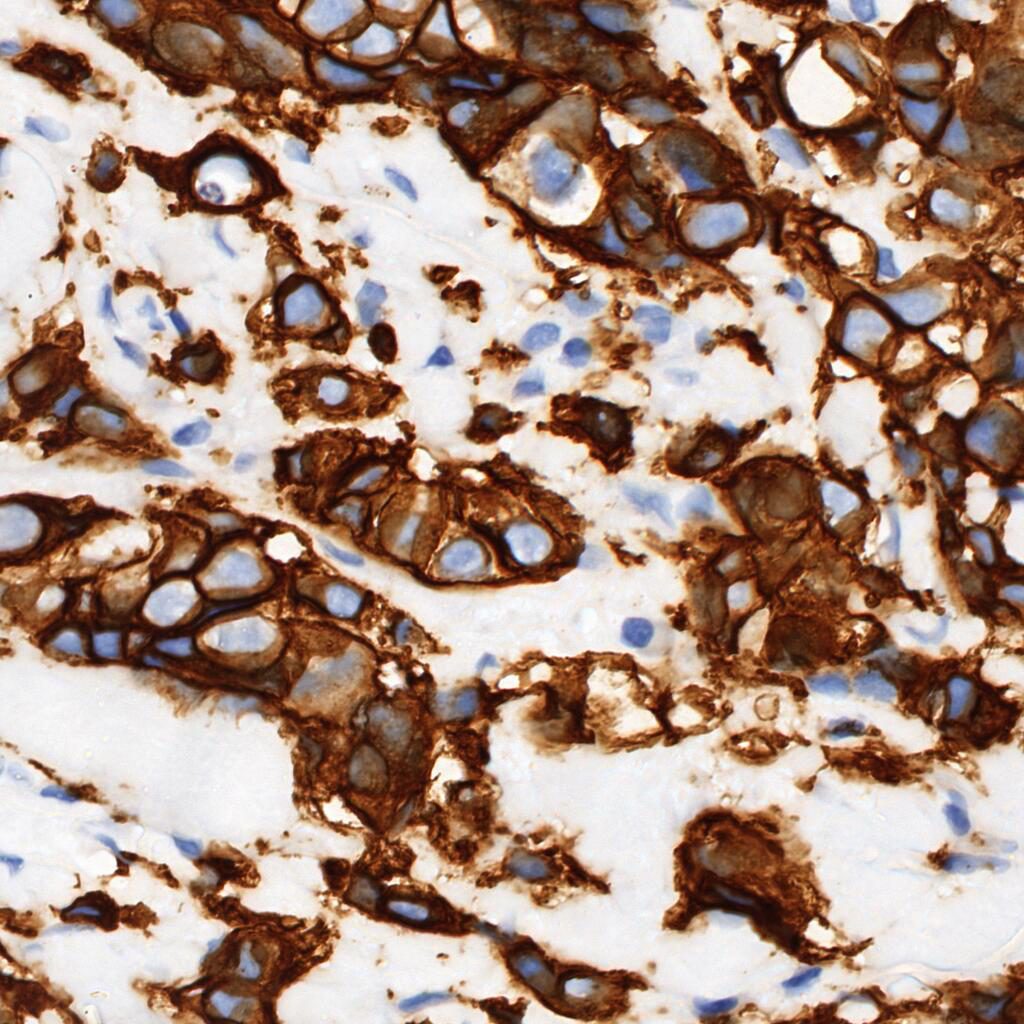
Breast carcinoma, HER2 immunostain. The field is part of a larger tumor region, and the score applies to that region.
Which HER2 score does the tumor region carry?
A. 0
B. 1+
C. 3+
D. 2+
C. 3+